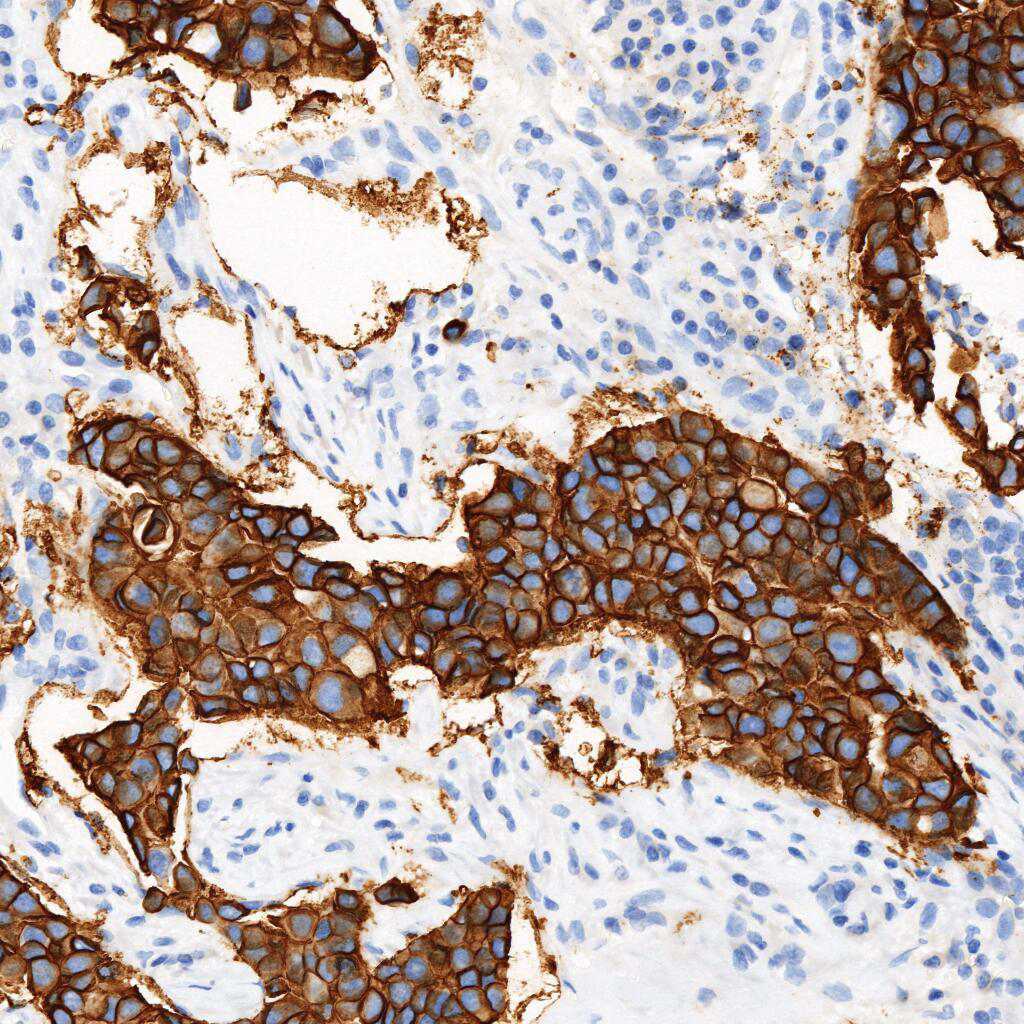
Breast cancer tissue stained for HER2.
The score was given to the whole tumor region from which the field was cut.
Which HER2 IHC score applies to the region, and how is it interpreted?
HER2 score of the region: 3+, positive.